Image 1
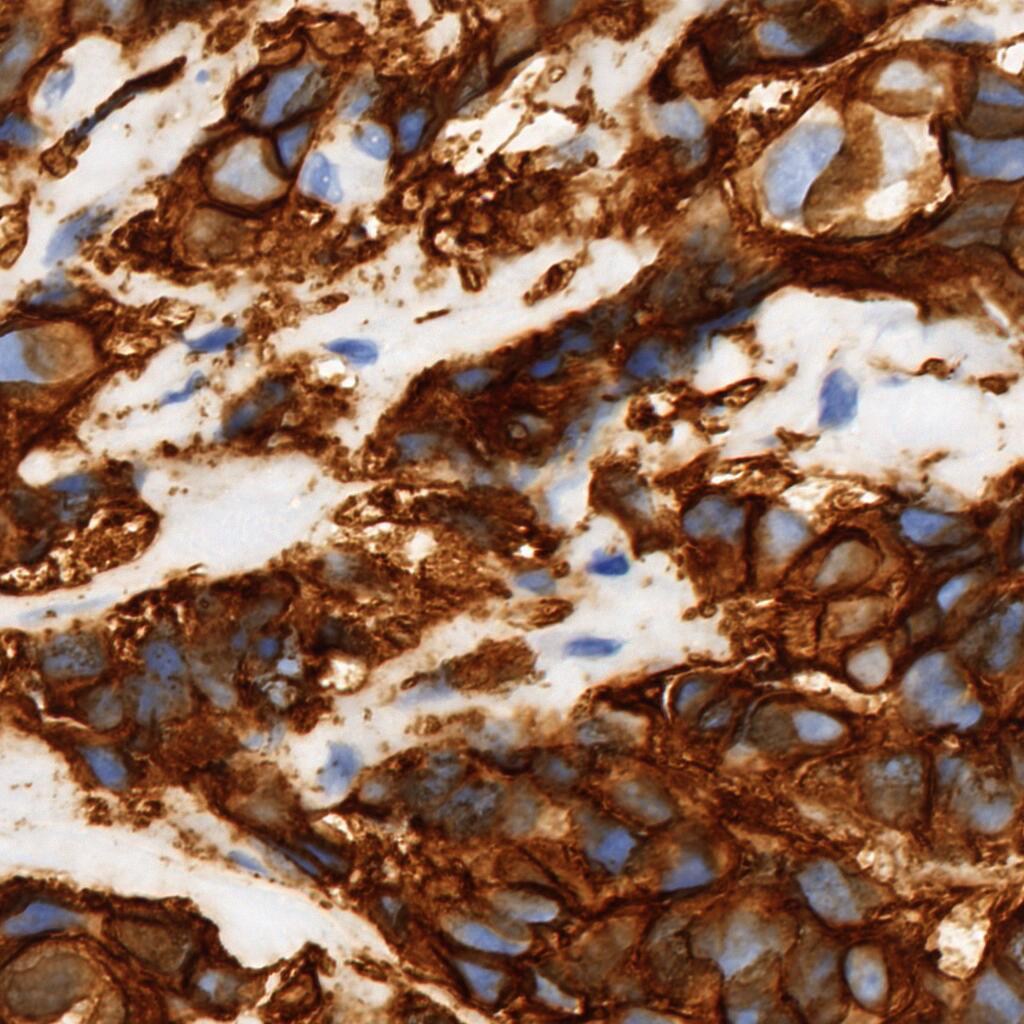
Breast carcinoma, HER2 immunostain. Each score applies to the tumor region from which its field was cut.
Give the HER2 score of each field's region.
HER2 score of the region: 3+, positive. One field does not decide a patient's score, which is read over all tumor cells in the specimen.
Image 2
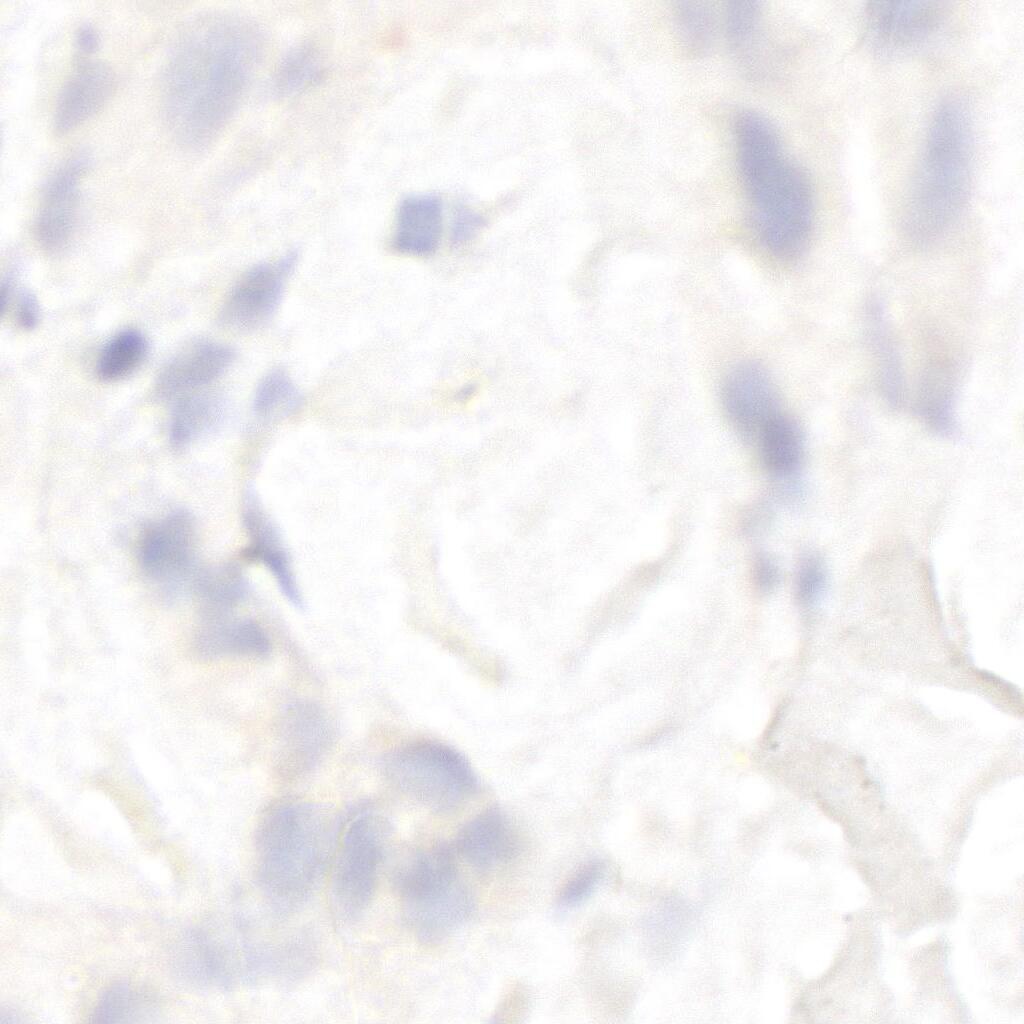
The region scores 0, which is negative.